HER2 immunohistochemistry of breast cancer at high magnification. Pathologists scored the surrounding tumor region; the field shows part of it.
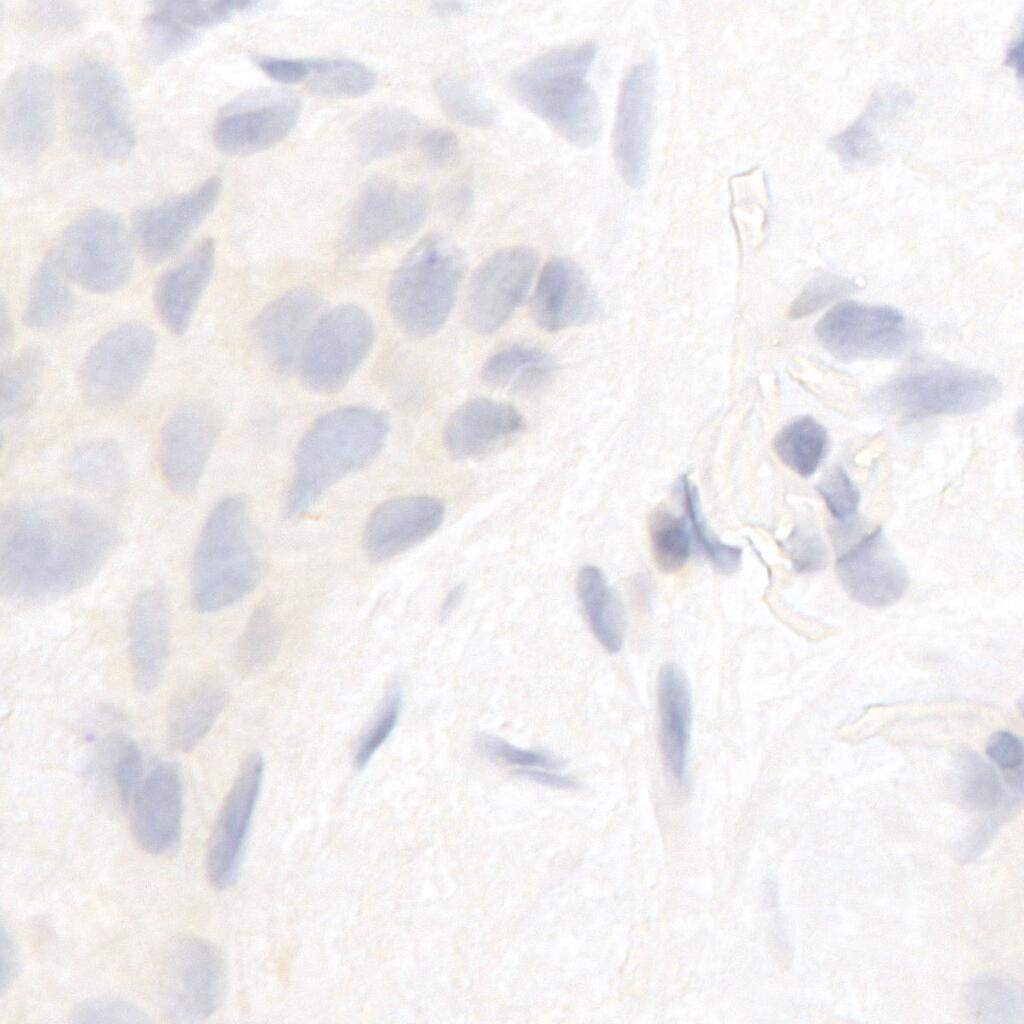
HER2 score of the region: 0, negative. A patient's HER2 score is read over the whole tumor, not one field.